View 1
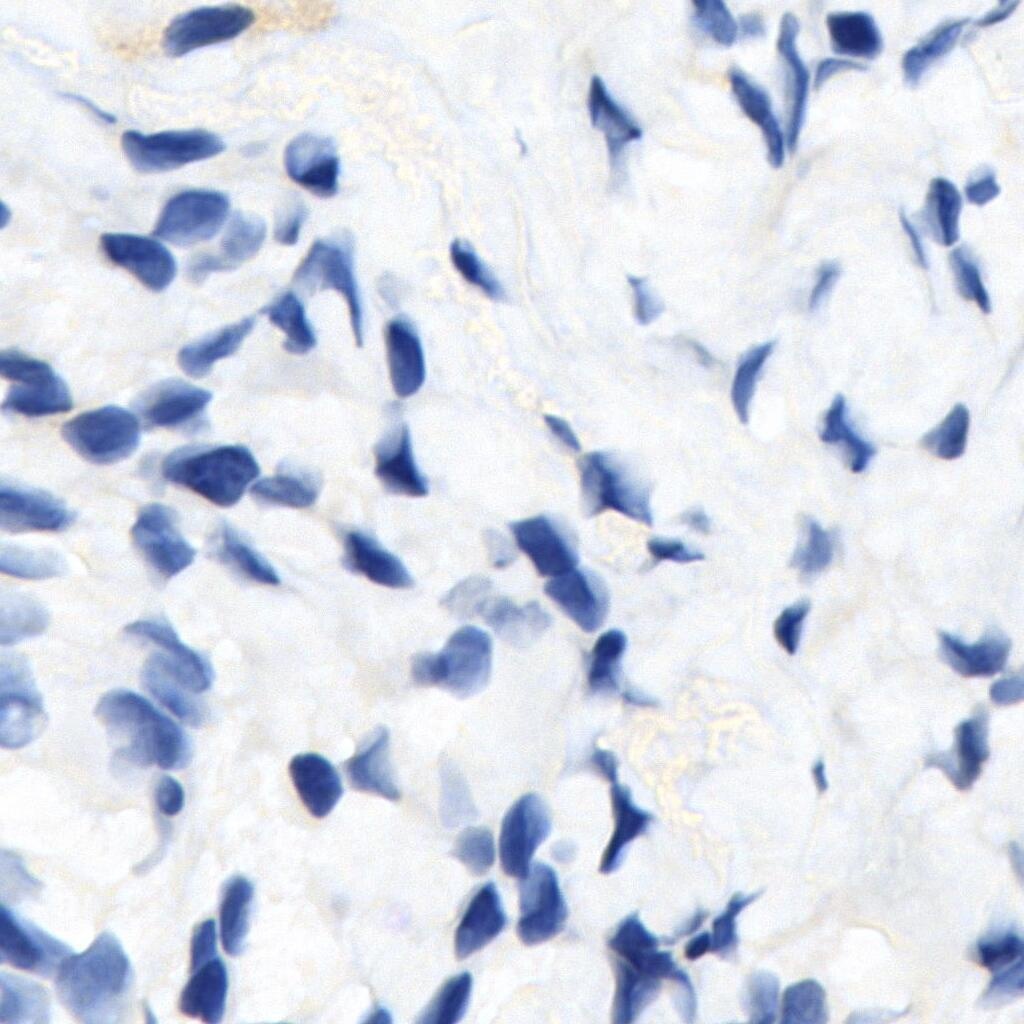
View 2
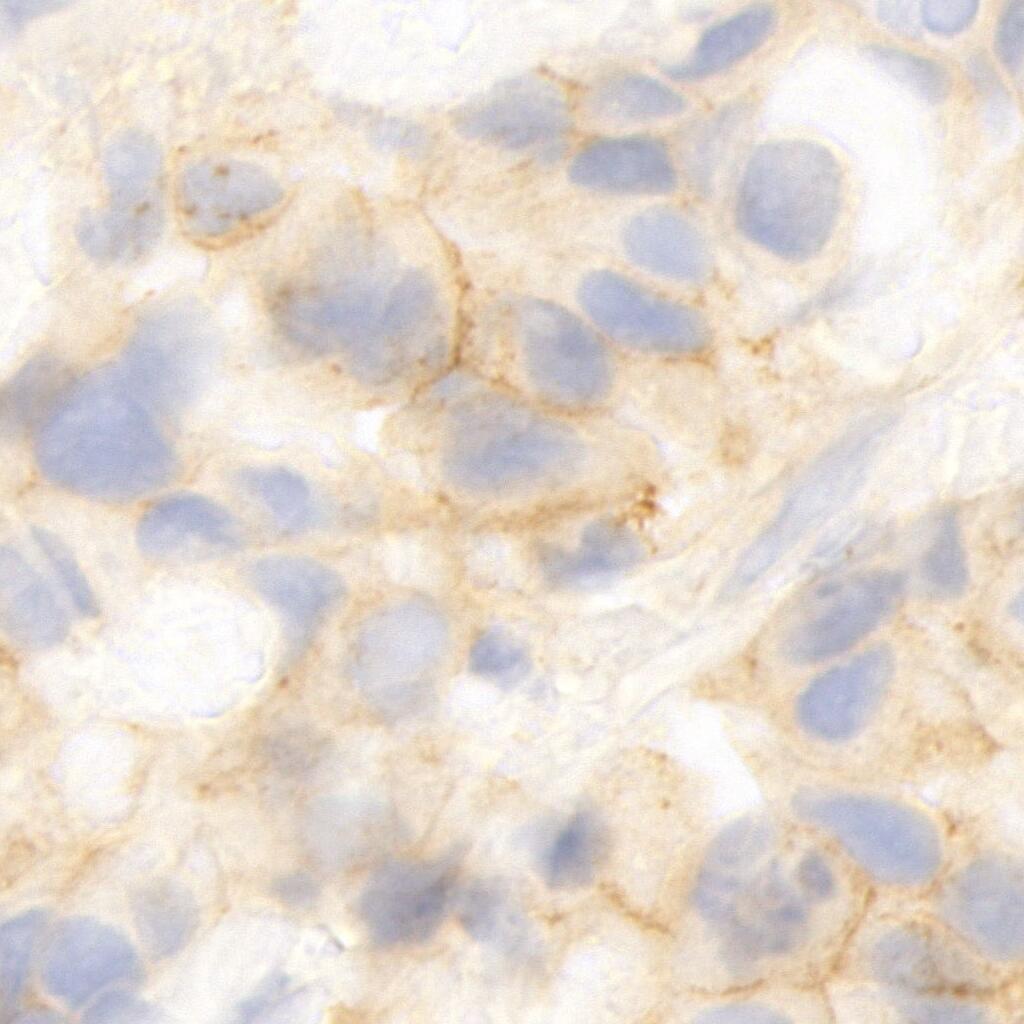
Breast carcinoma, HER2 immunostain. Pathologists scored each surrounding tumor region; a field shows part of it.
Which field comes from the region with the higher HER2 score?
The region of View 2 (1+) scores higher than the region of View 1 (0).
View 1: negative.
View 2: negative.